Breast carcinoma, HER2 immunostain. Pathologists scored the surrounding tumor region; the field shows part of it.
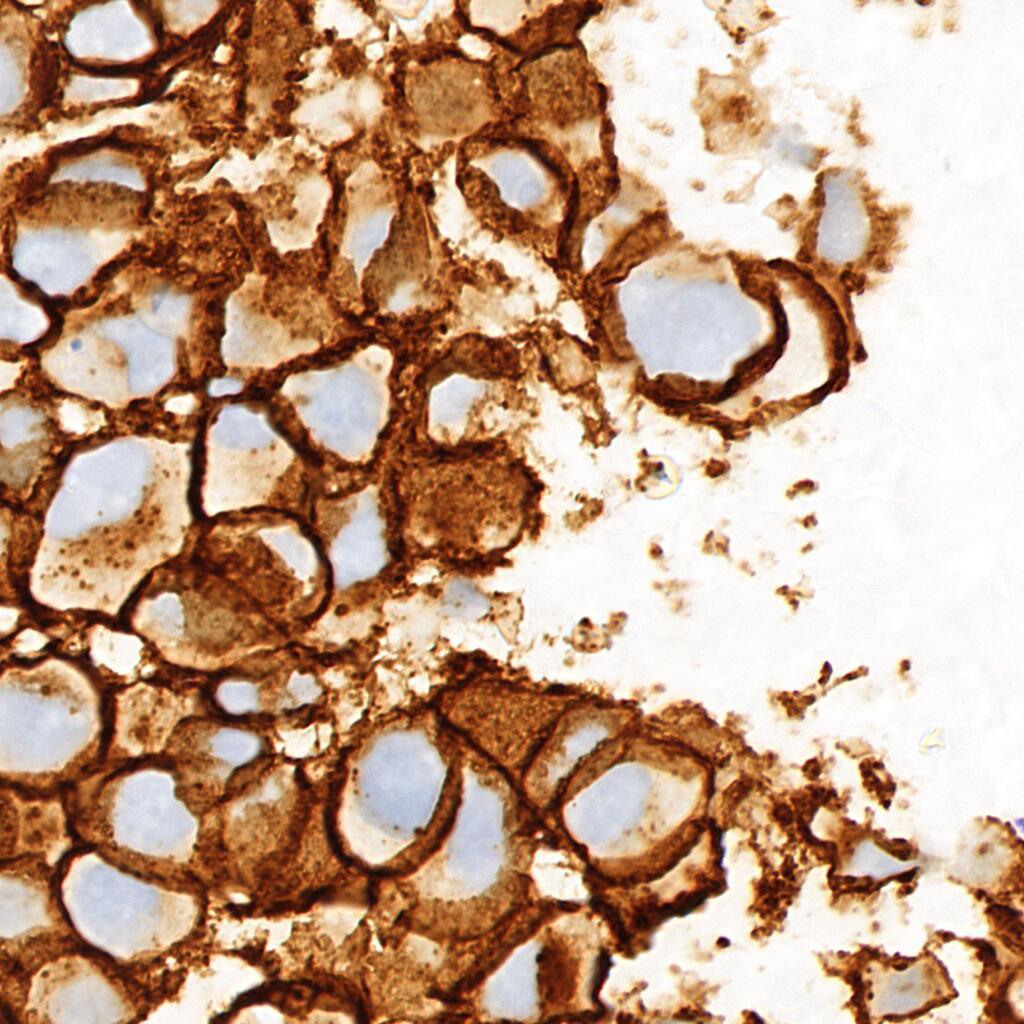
HER2 score of the region: 3+
Interpretation: positive